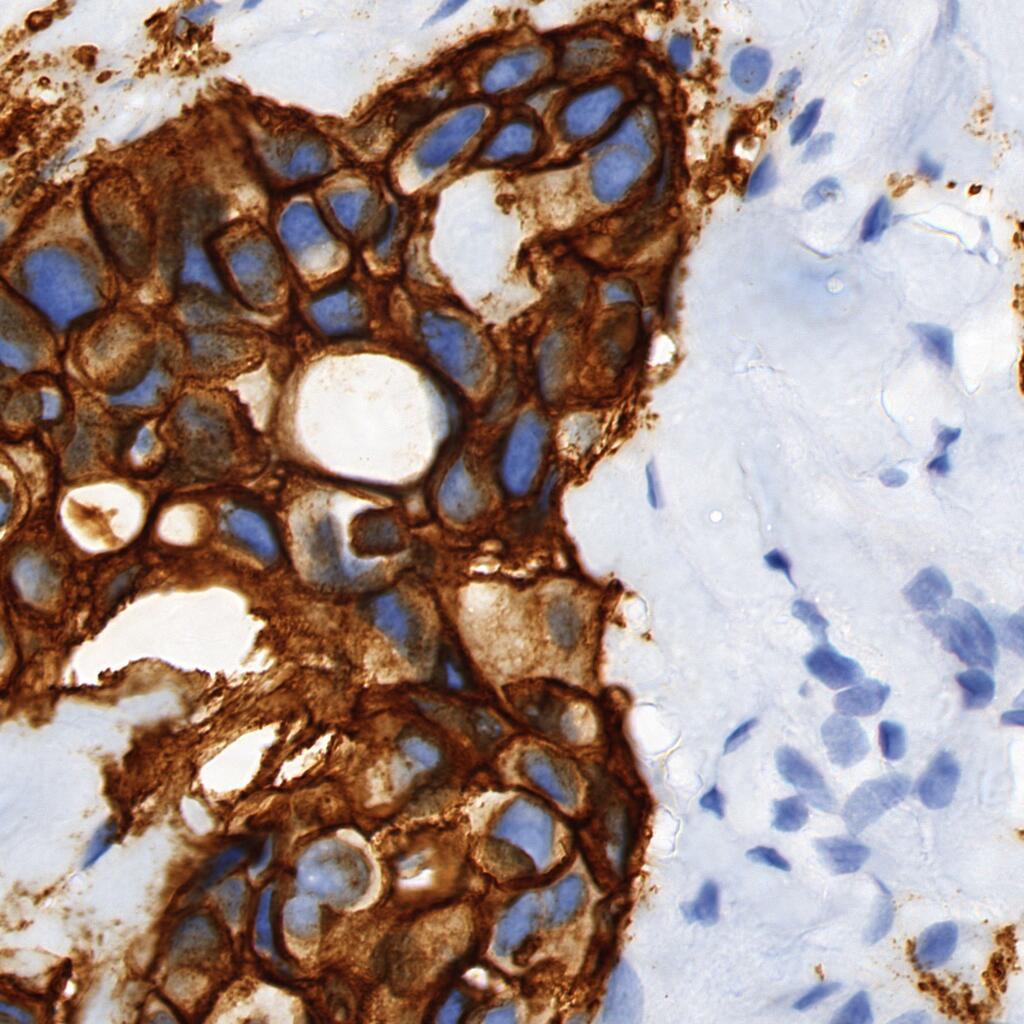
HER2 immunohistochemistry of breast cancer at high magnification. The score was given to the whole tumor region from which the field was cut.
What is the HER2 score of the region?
The region scores 3+, a score defined as strong, complete circumferential membrane staining in more than 10% of tumor cells. The result is positive.